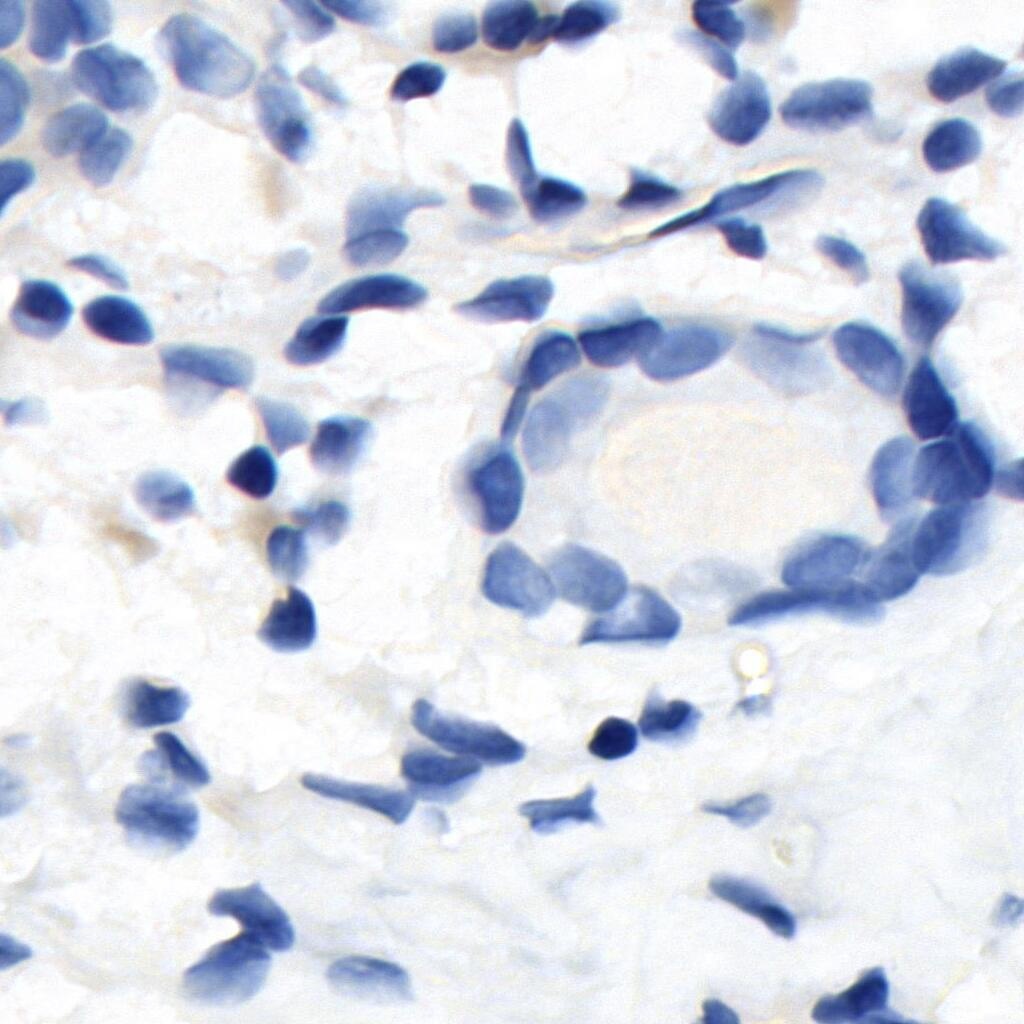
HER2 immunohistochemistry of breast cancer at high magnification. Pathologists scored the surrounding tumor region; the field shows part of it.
IHC score of the tumor region: 0
Interpretation: negative